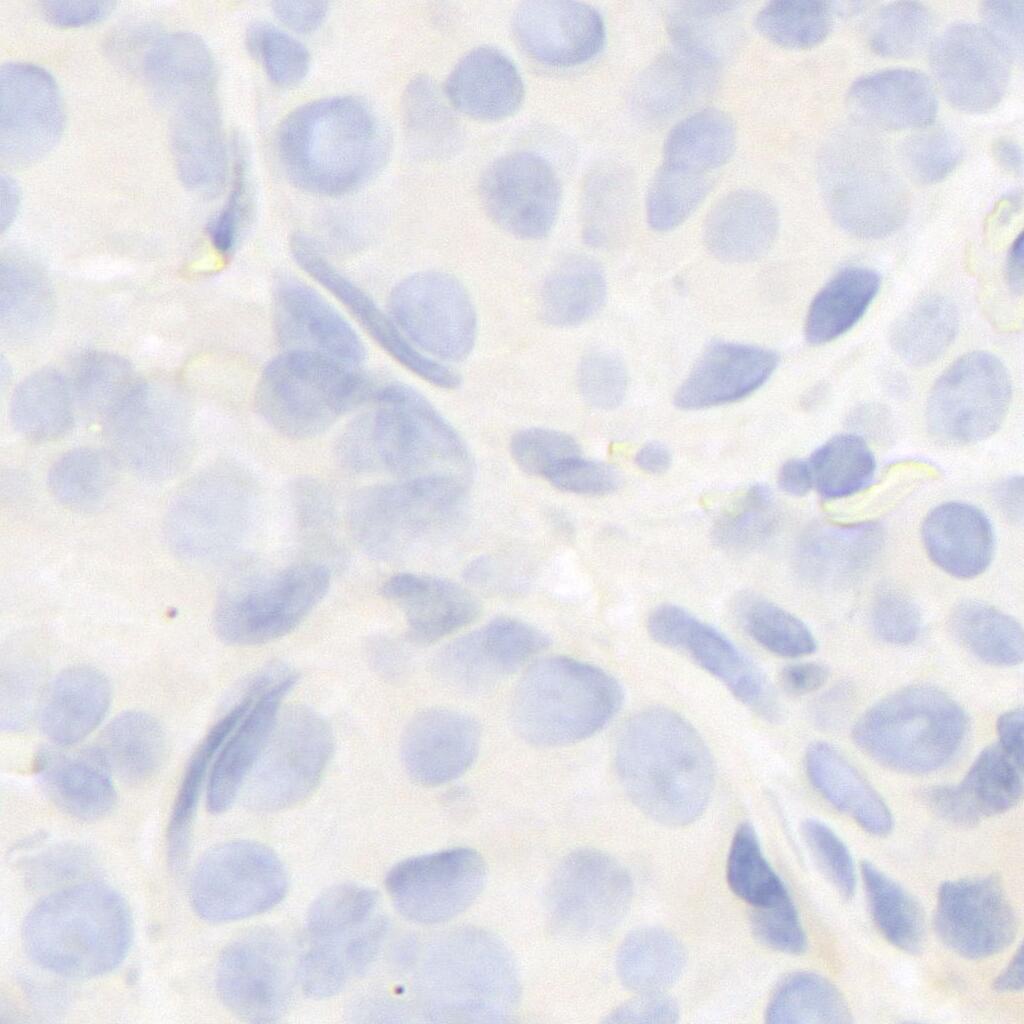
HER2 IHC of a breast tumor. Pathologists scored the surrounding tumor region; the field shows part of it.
Region's HER2 IHC score: 0, negative.